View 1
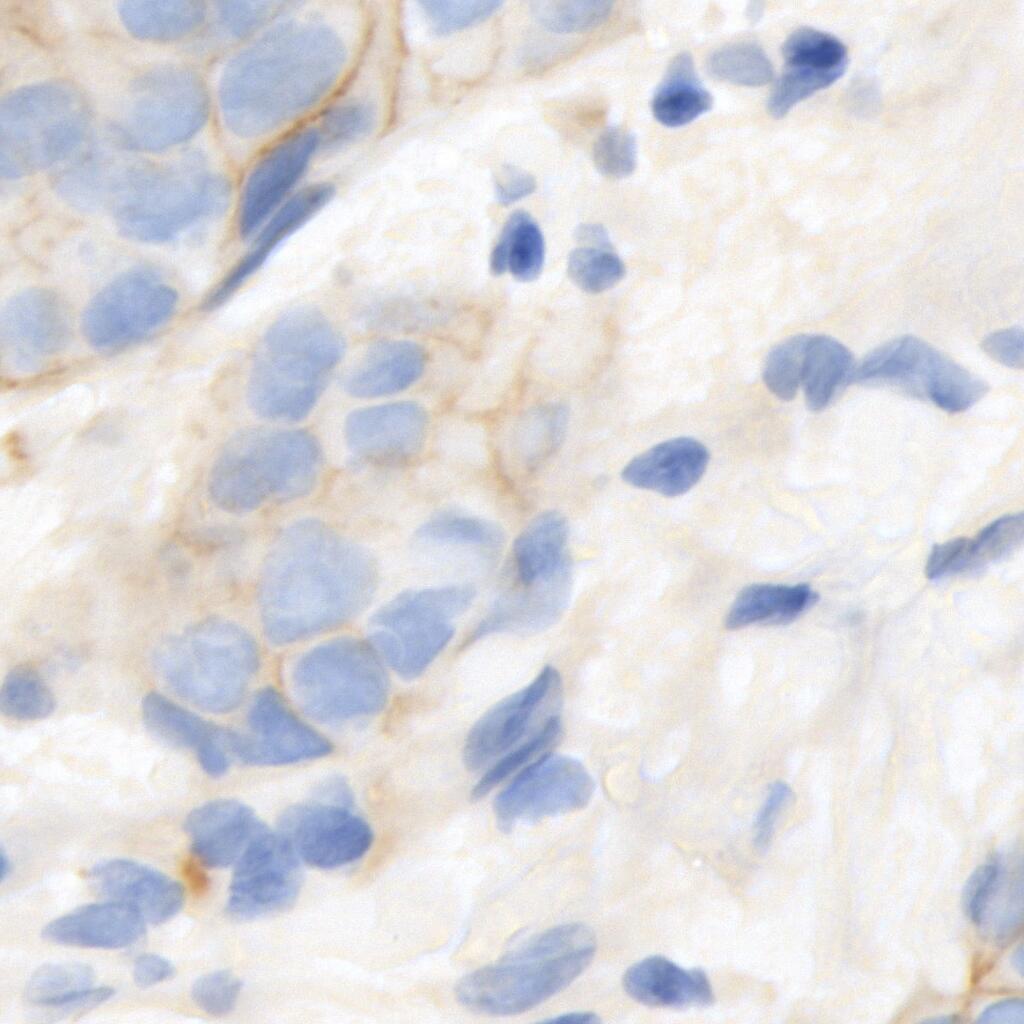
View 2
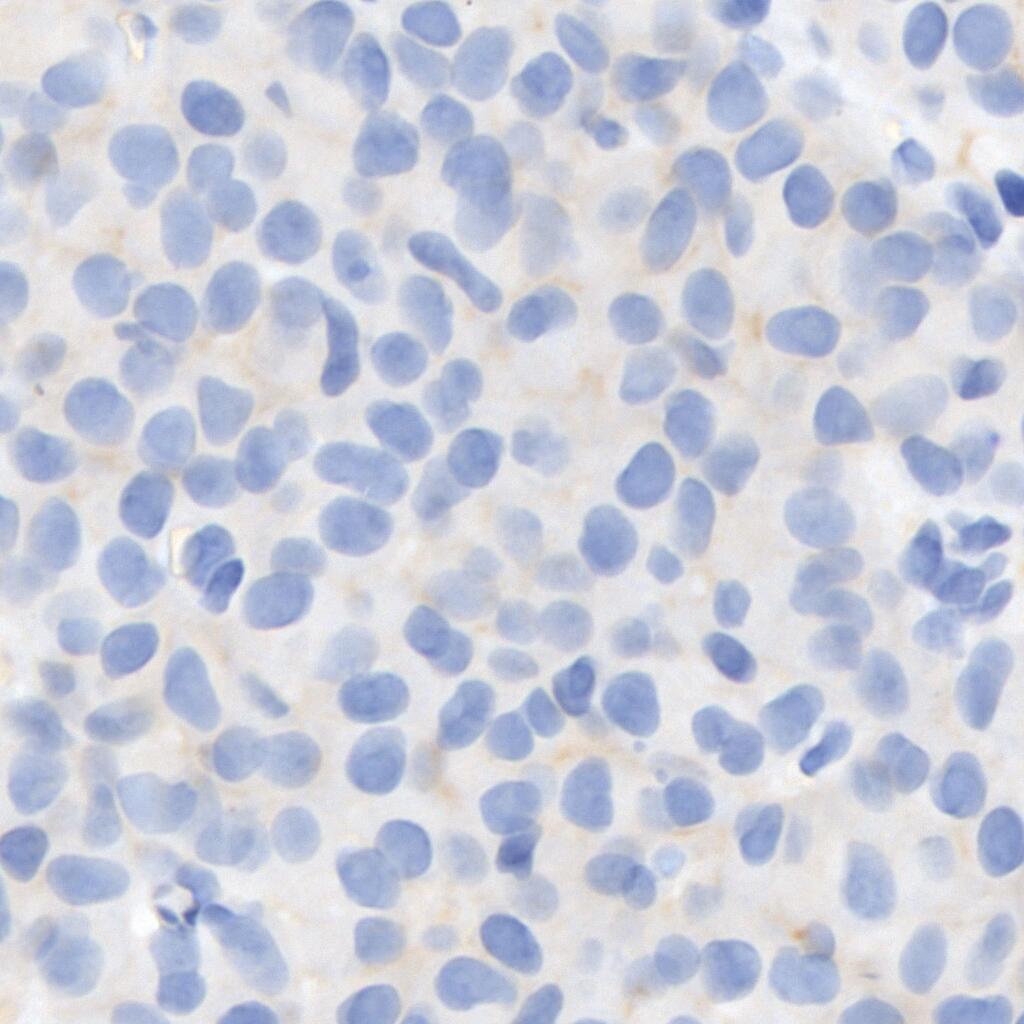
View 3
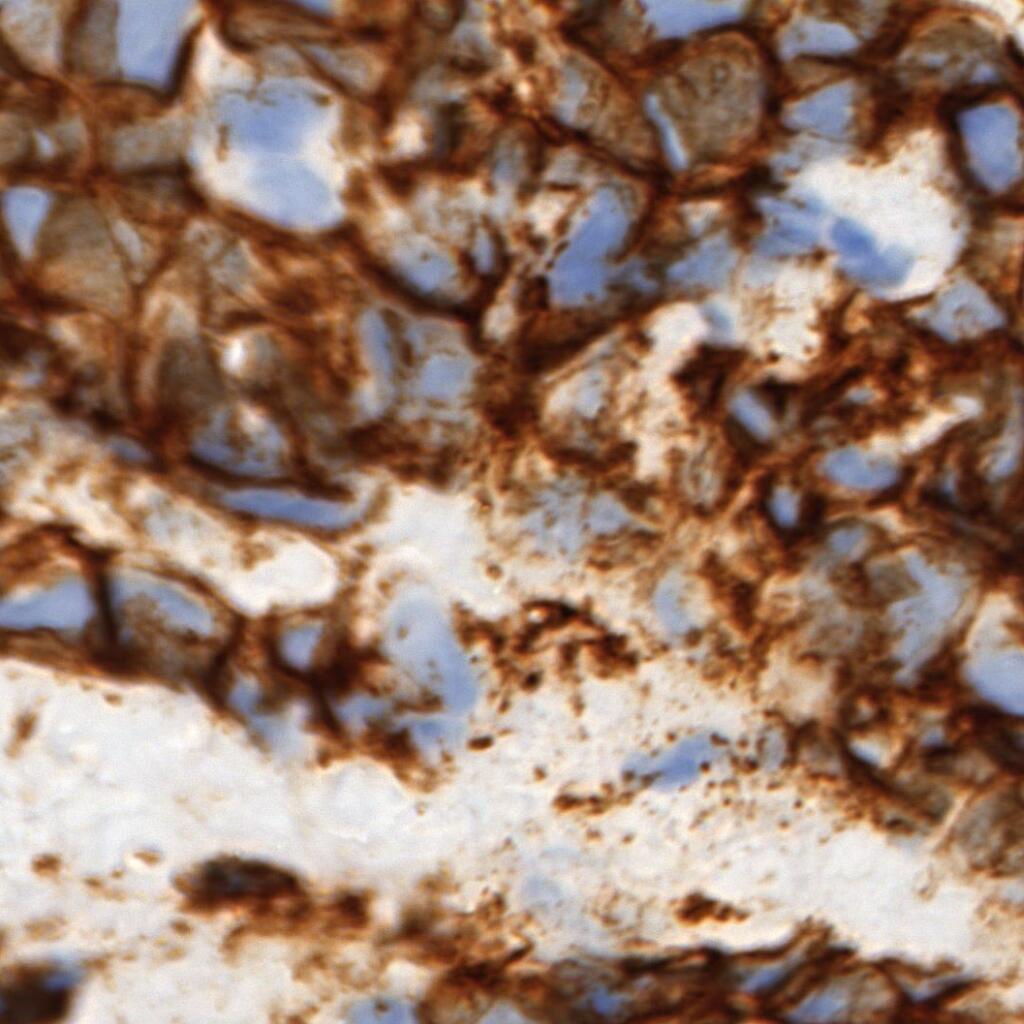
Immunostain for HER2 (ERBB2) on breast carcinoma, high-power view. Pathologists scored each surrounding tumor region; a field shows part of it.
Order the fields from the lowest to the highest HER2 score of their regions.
View 2 (0), View 1 (1+), View 3 (3+).
View 1: negative.
View 2: negative.
View 3: positive.